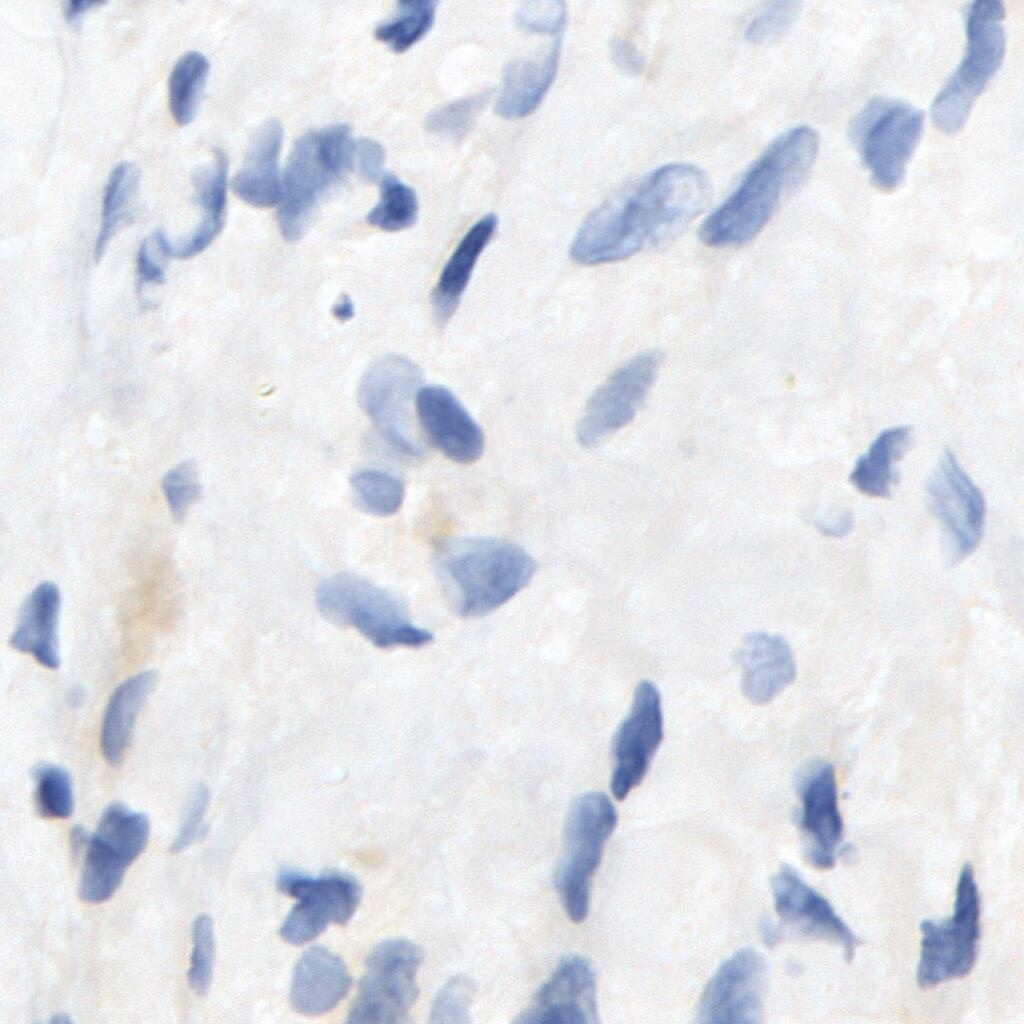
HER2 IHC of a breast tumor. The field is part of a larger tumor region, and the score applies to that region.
{"region_her2_score": "0", "interpretation": "negative"}